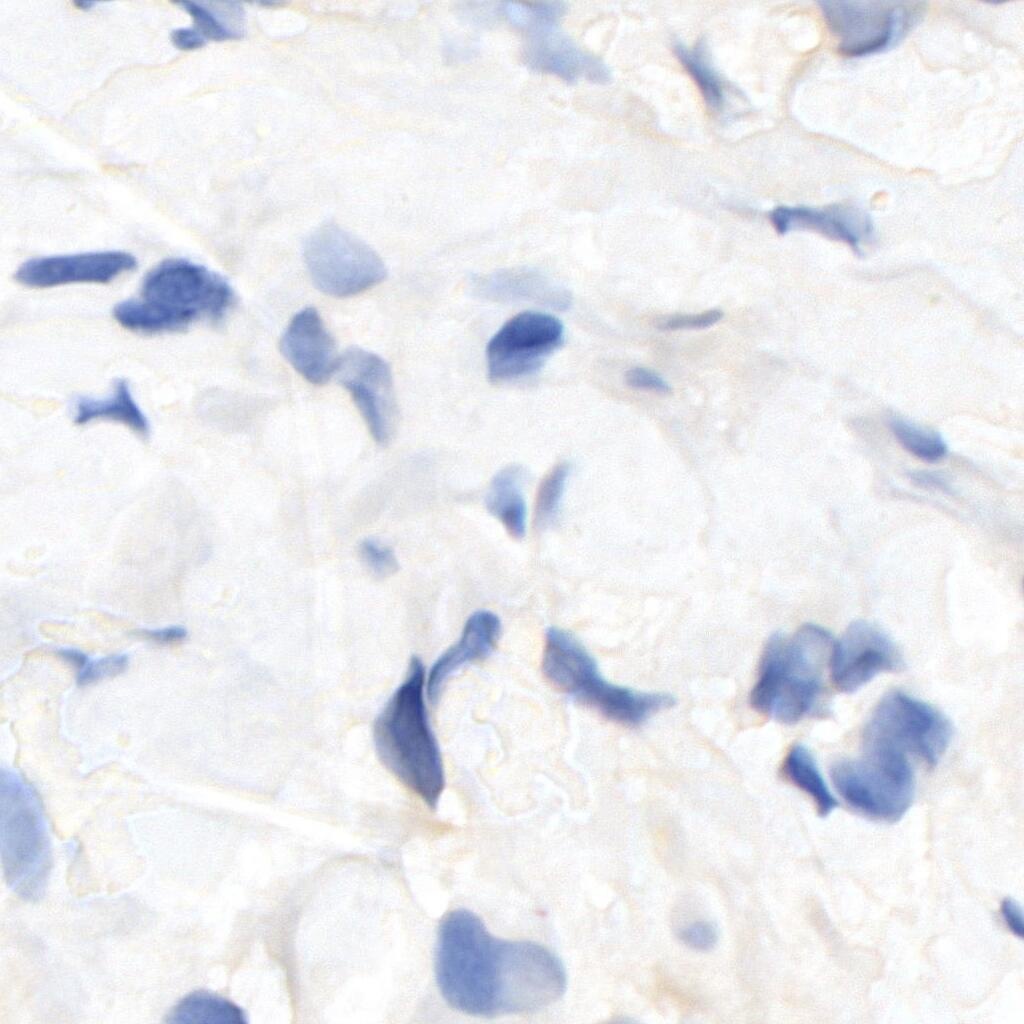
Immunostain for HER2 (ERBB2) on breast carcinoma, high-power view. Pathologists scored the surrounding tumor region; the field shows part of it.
The region scores 0, which is negative.